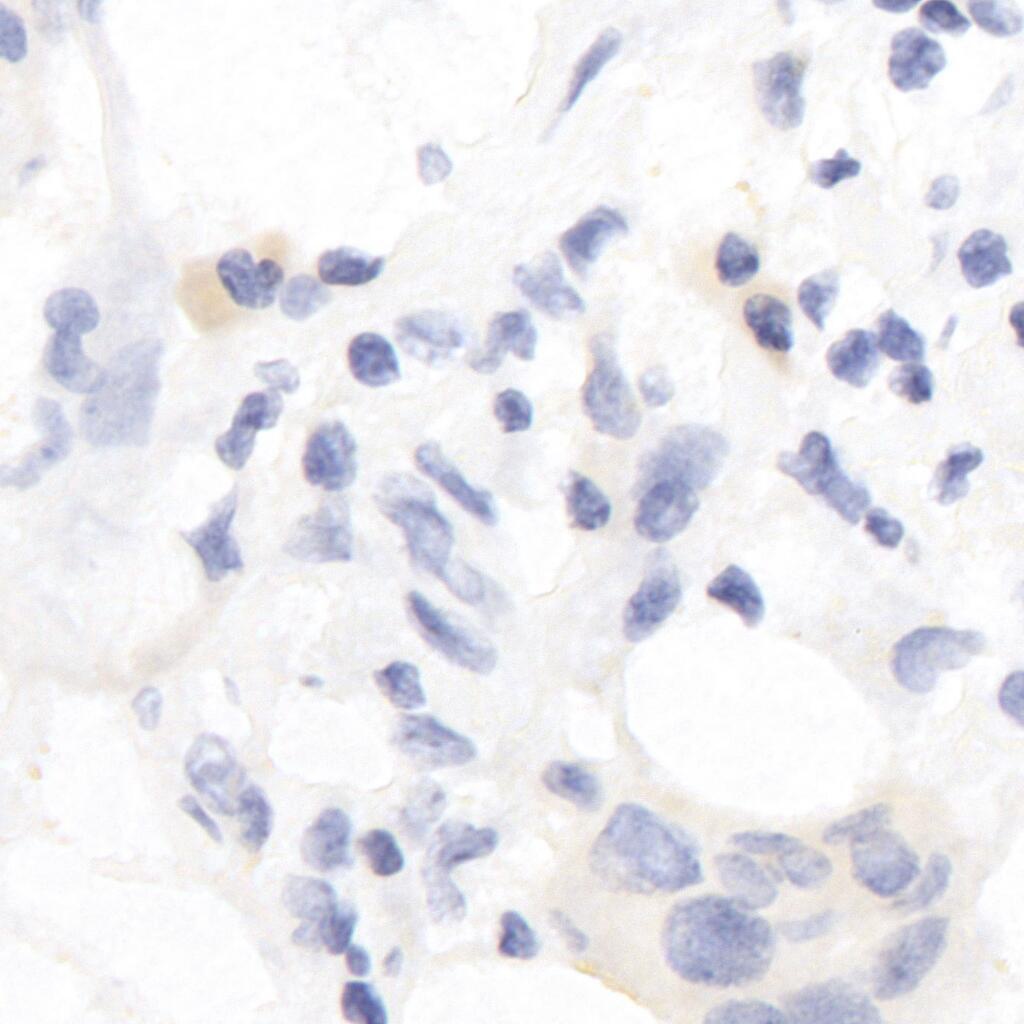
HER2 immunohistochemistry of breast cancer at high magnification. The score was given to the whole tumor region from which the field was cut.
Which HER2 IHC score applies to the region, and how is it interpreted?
The region is negative for HER2 by immunohistochemistry (score 0).